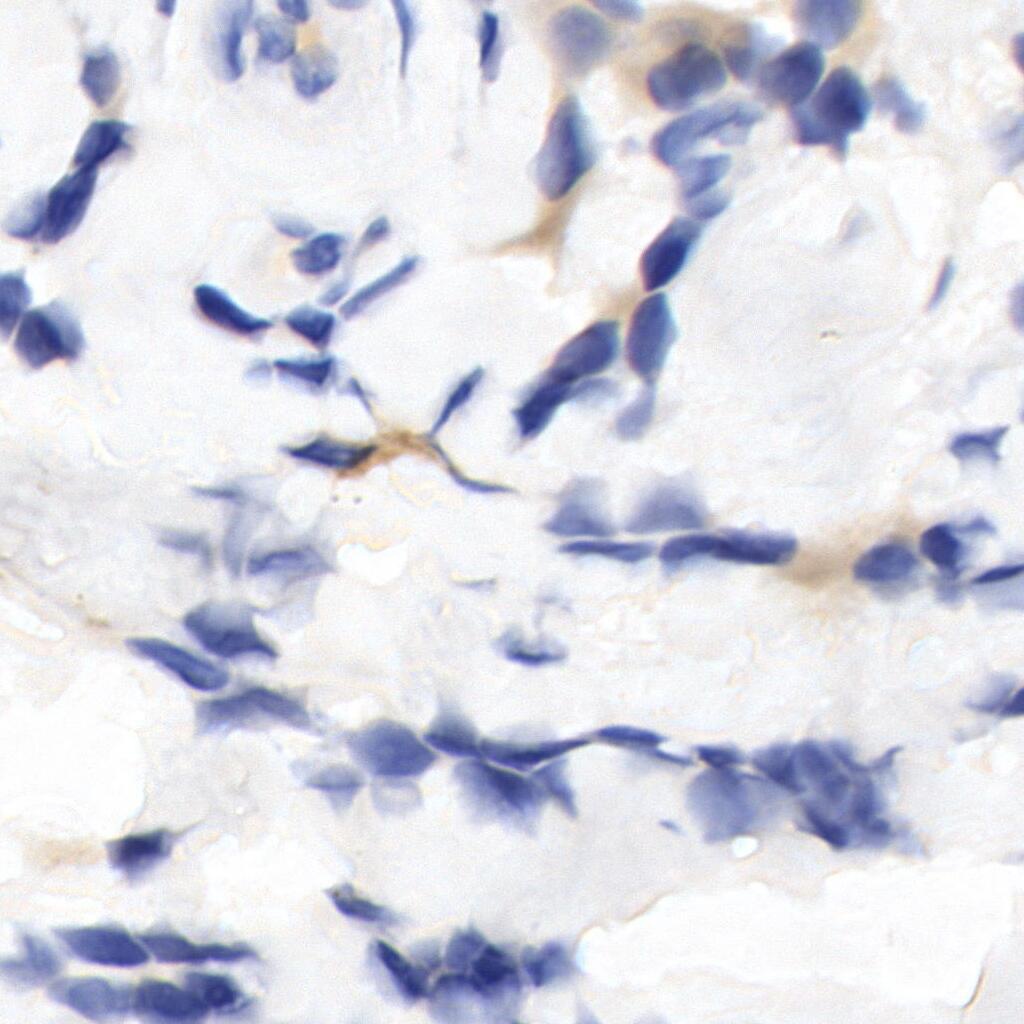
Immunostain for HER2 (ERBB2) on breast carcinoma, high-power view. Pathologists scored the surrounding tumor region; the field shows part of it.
The region scores 0, which is negative.